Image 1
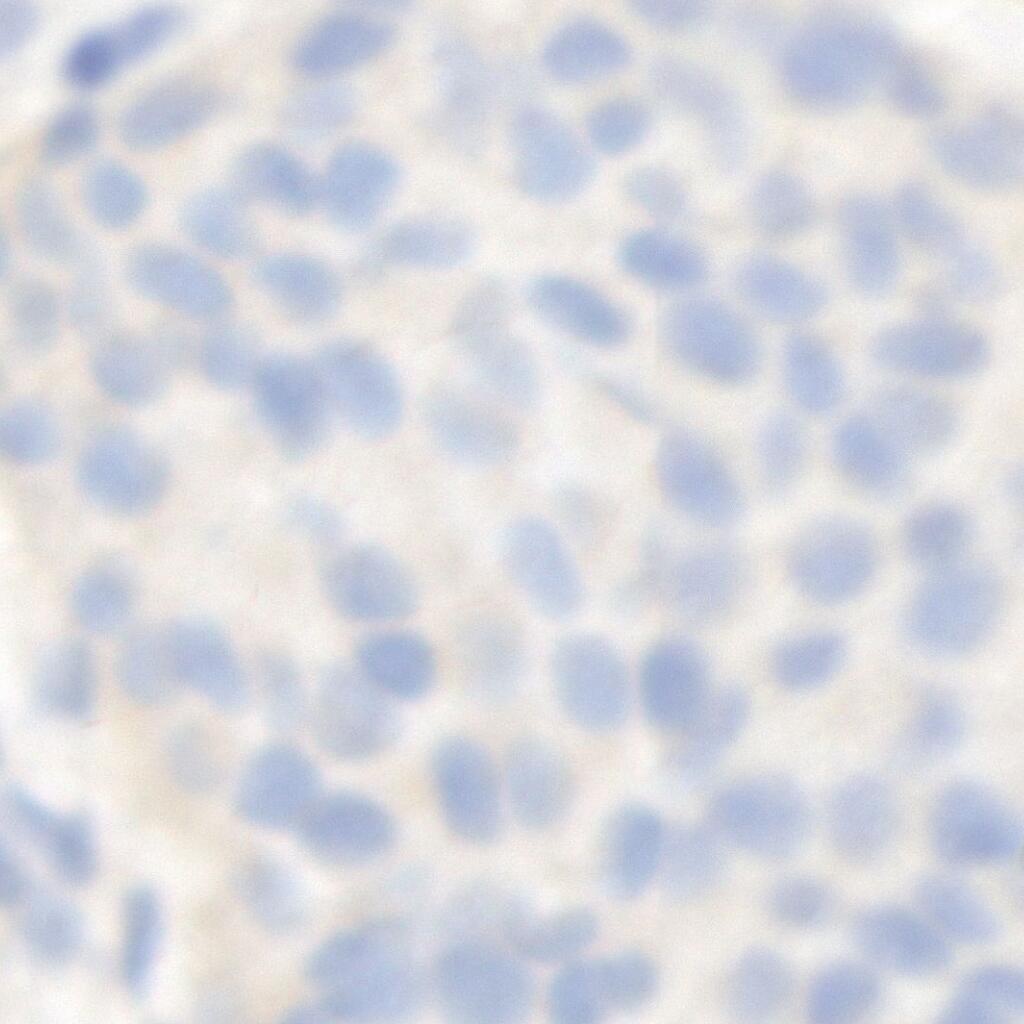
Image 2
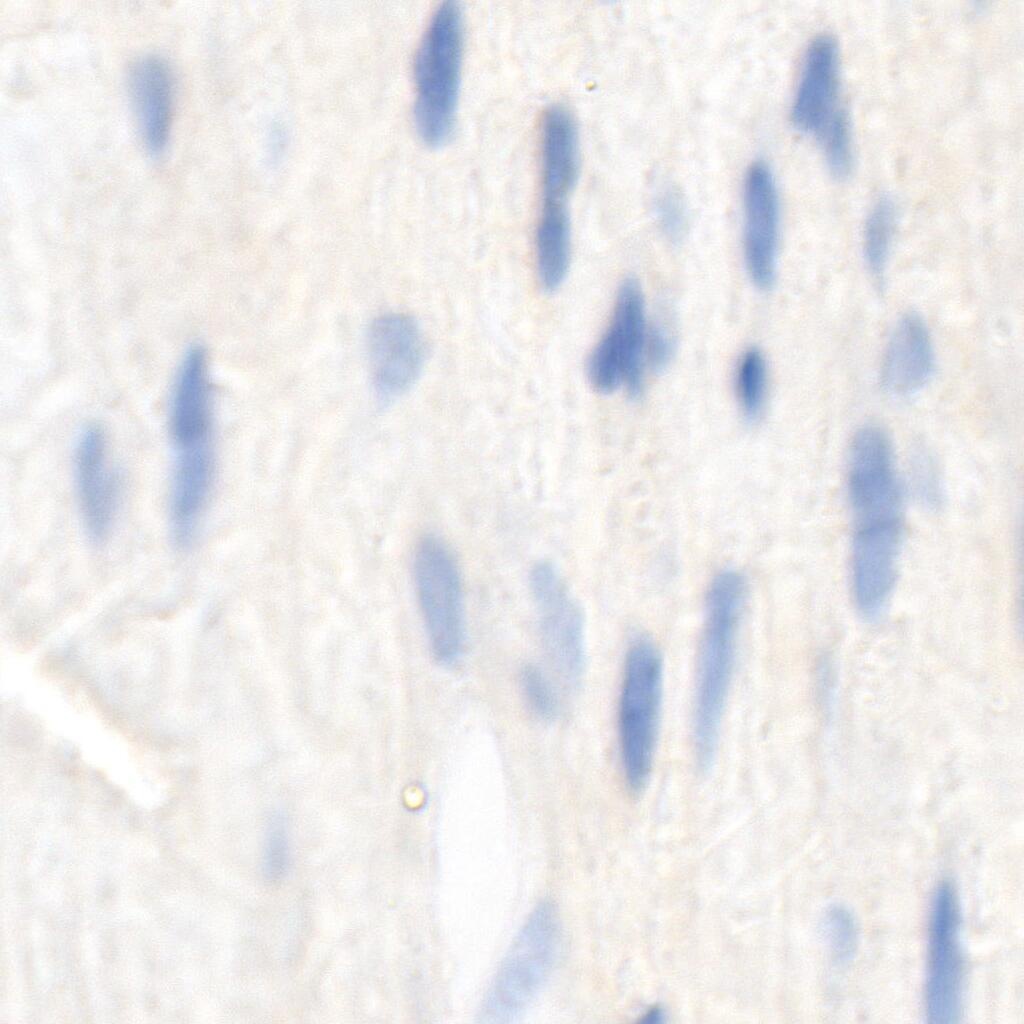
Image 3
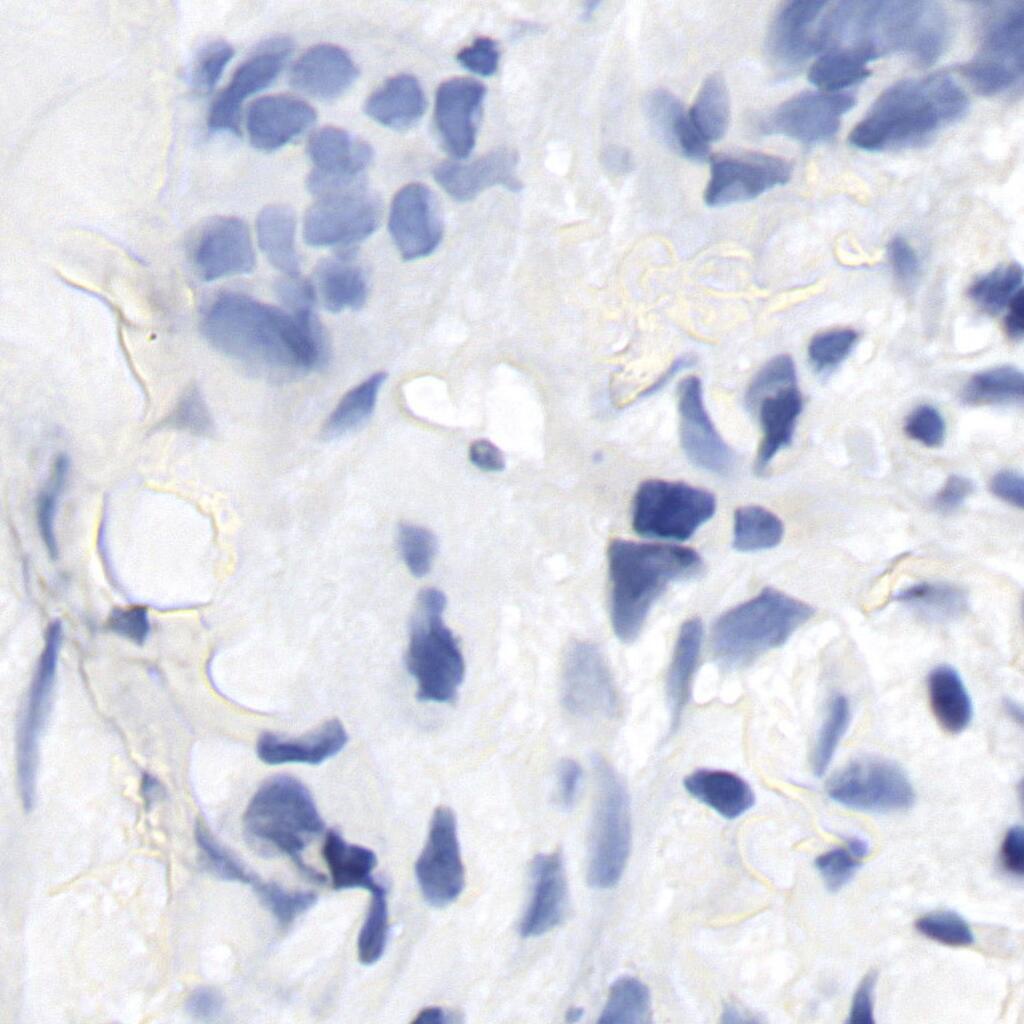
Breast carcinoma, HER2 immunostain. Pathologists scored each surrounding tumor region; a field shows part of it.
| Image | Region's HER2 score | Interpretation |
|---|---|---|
| 1 | 0 | negative |
| 2 | 0 | negative |
| 3 | 0 | negative |